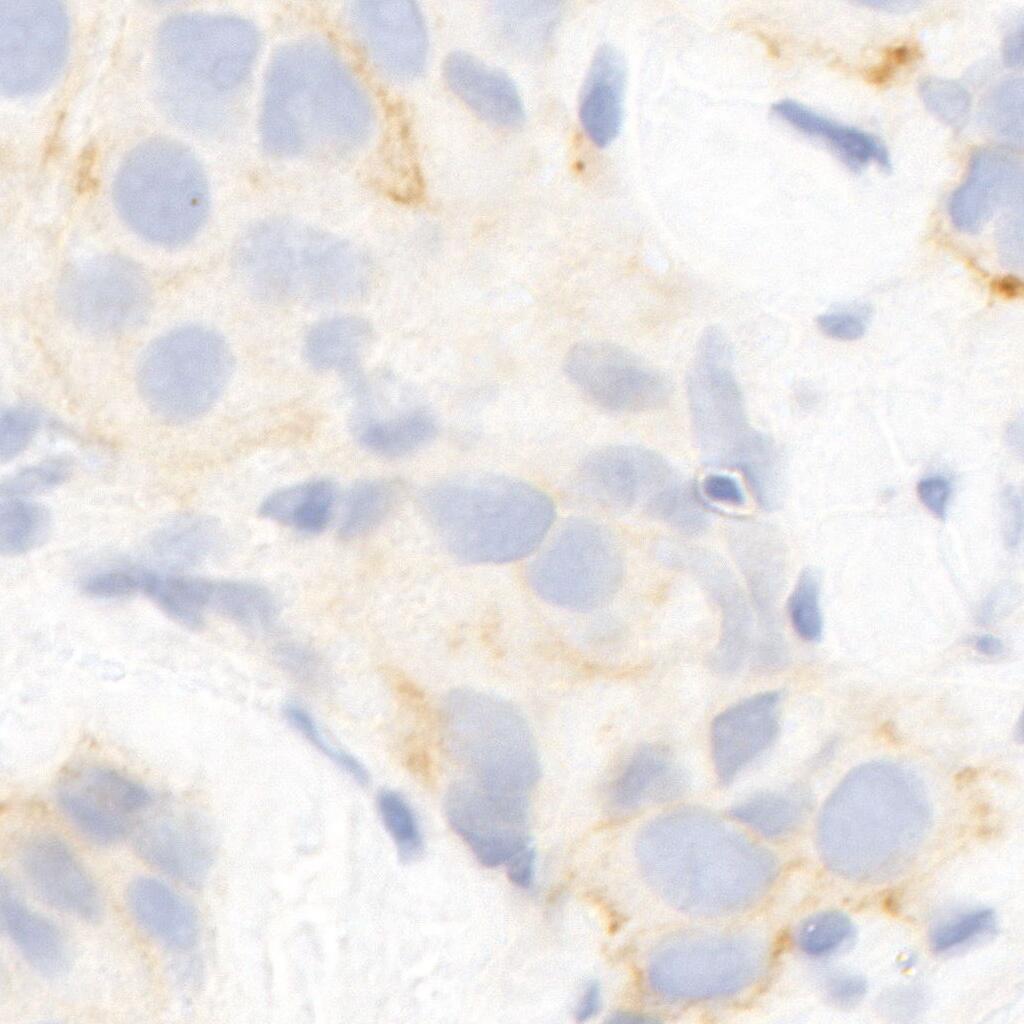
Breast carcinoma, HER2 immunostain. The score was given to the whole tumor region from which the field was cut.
{"region_her2_score": "1+", "interpretation": "negative"}